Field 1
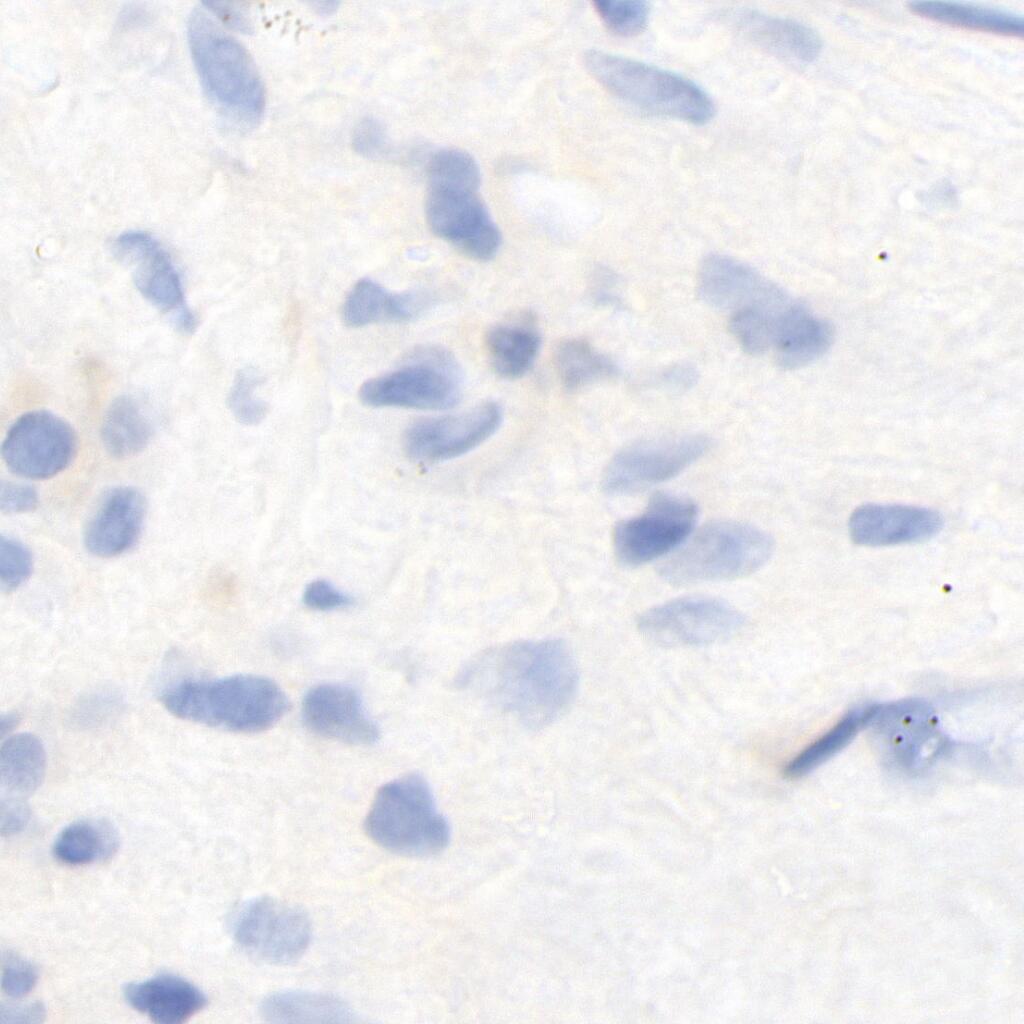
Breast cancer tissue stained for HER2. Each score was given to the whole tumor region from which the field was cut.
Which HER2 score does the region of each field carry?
Region's HER2 IHC score: 0, negative.
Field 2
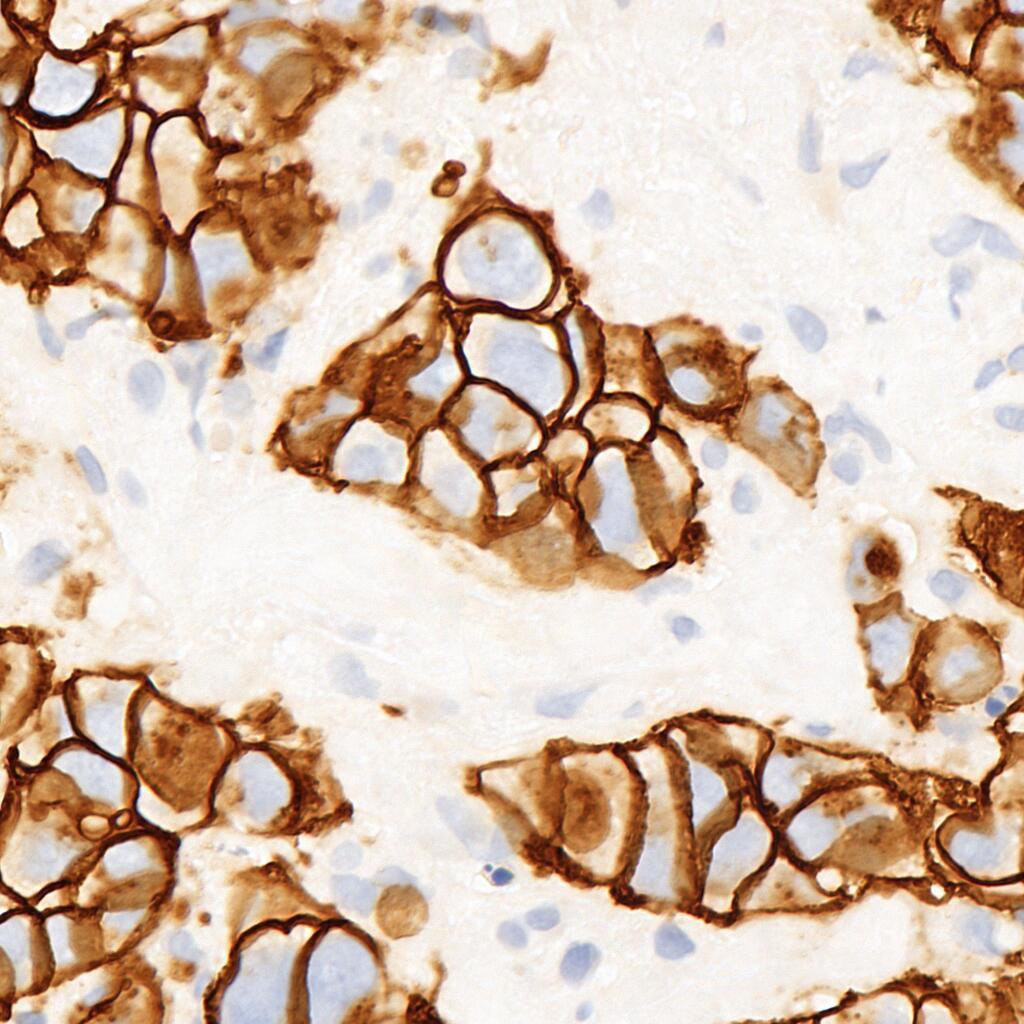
The region scores 3+, which is positive.
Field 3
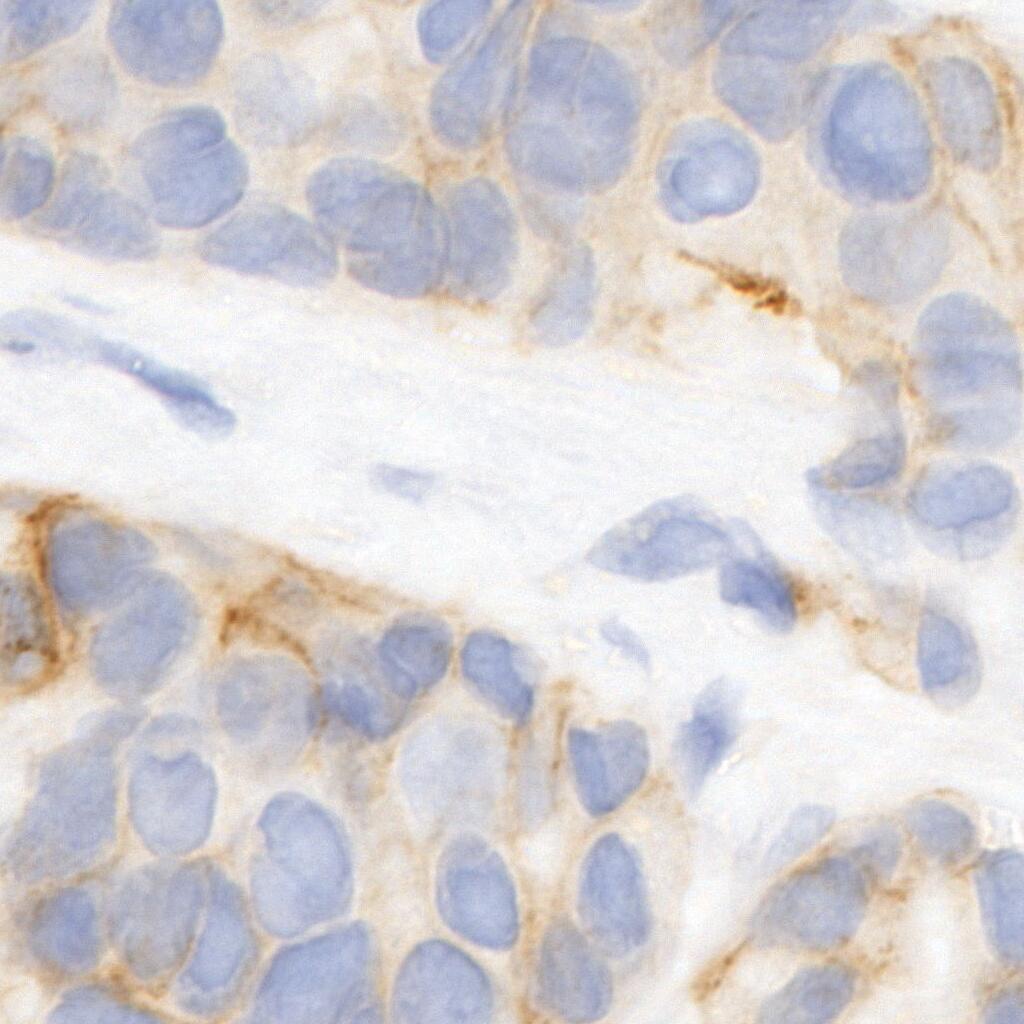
The region is negative for HER2 by immunohistochemistry (score 1+).